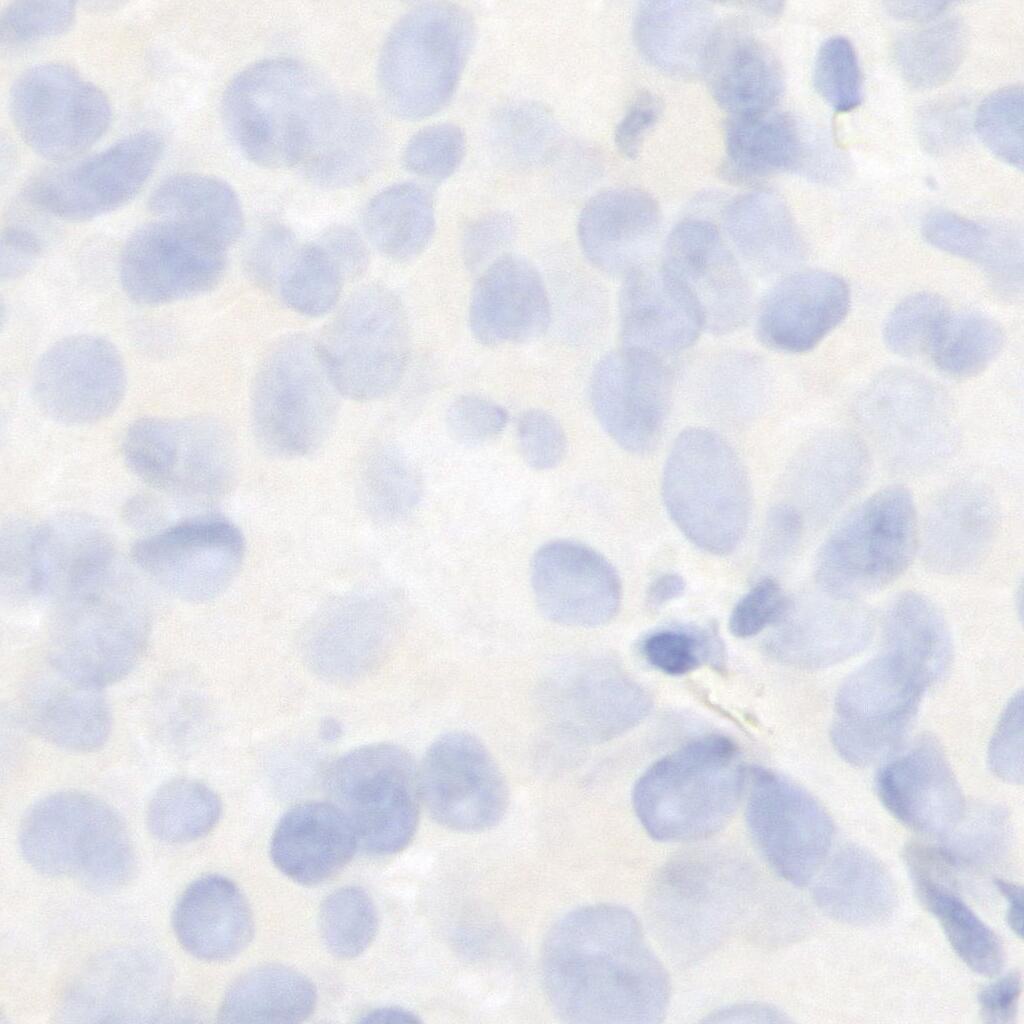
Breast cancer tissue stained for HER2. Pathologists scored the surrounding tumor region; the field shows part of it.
Region's HER2 IHC score: 0, negative.